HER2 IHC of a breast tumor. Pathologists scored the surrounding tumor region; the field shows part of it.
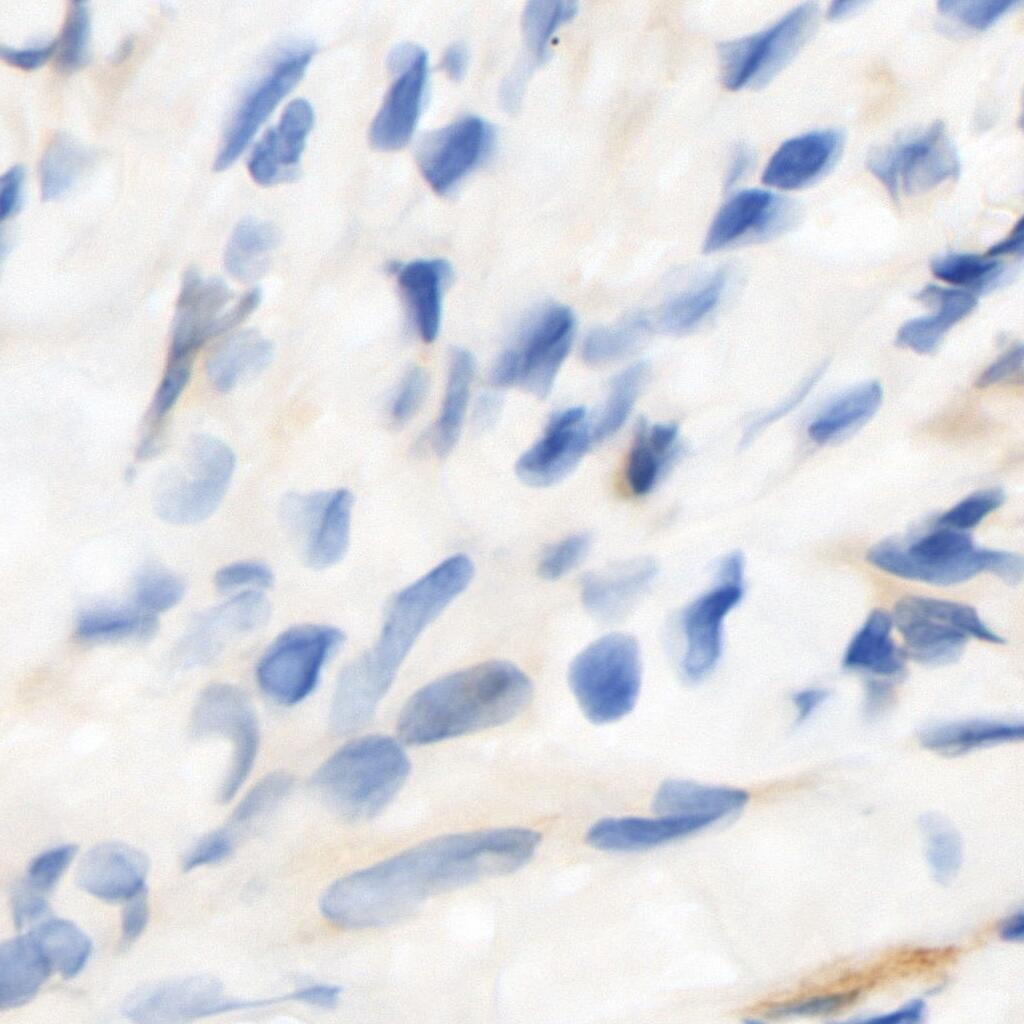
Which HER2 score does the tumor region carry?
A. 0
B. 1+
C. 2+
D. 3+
A. 0